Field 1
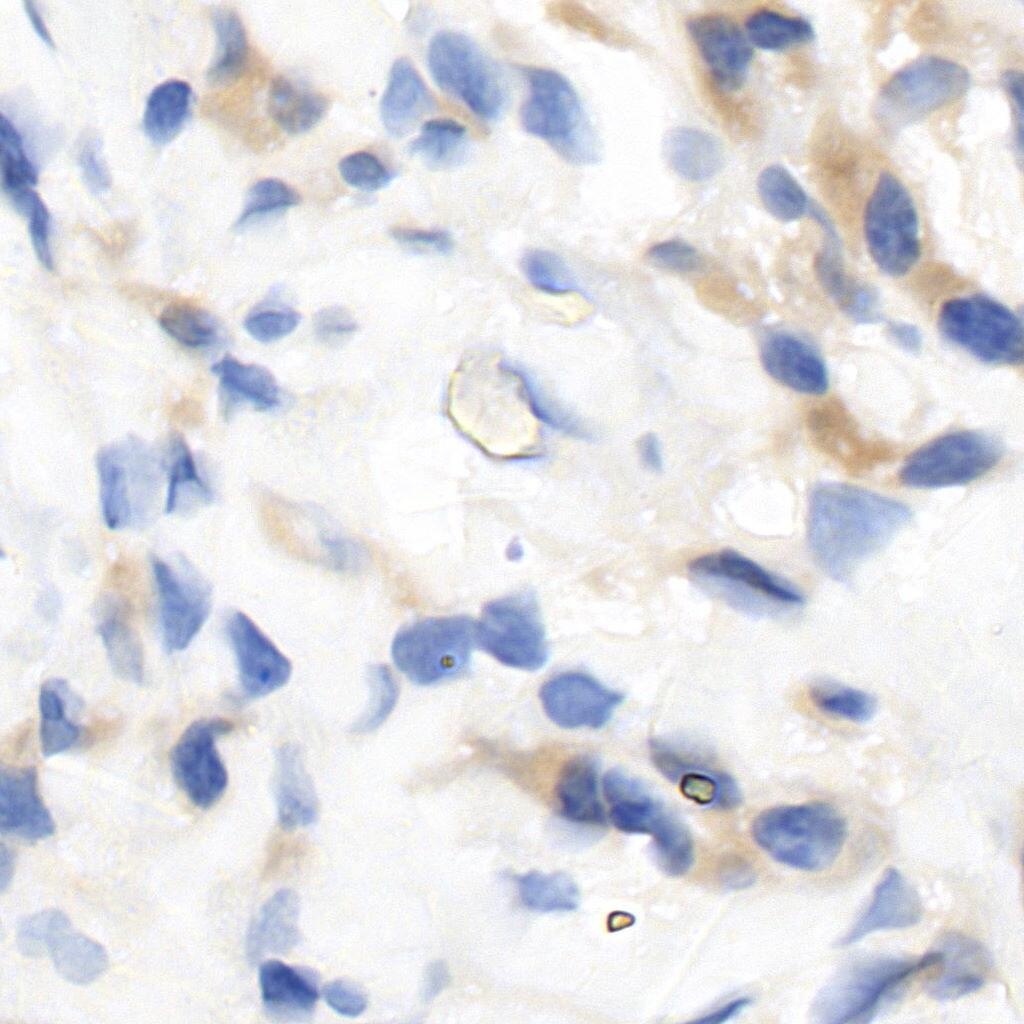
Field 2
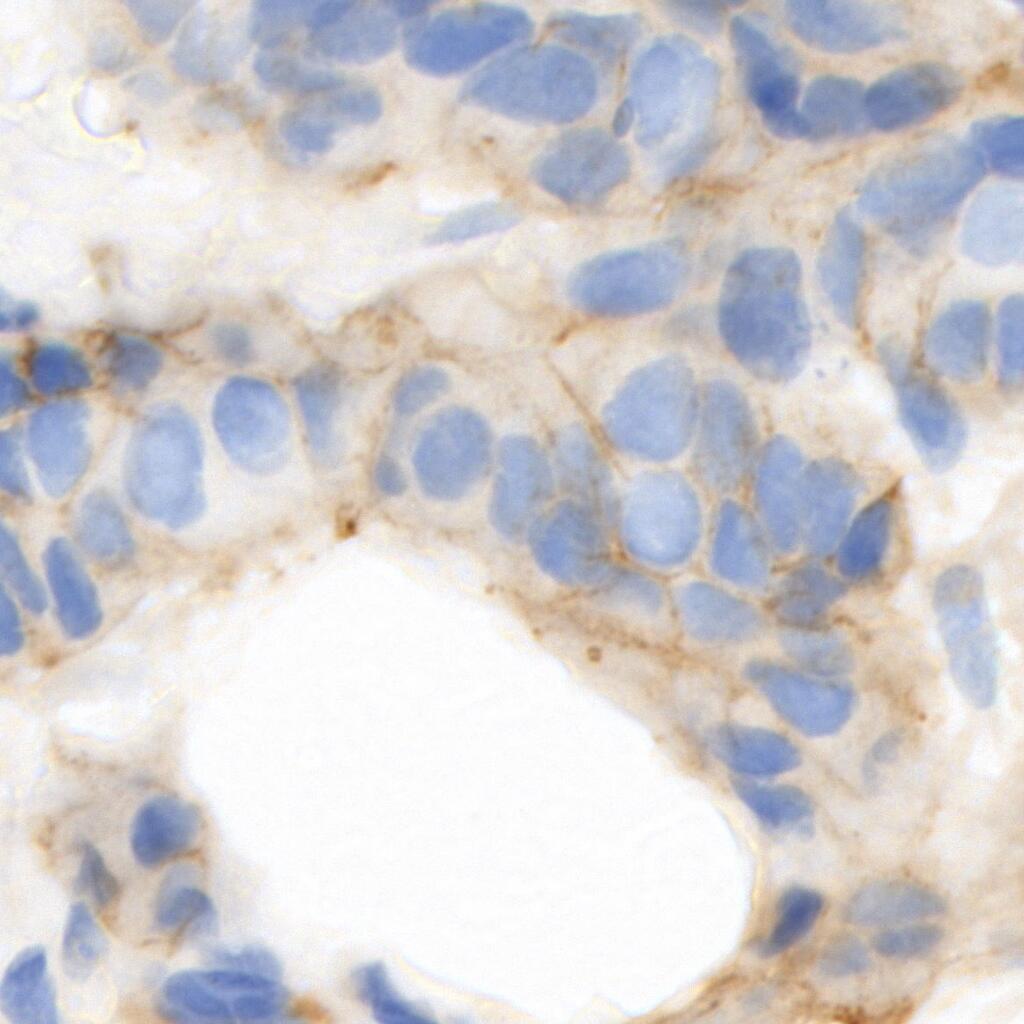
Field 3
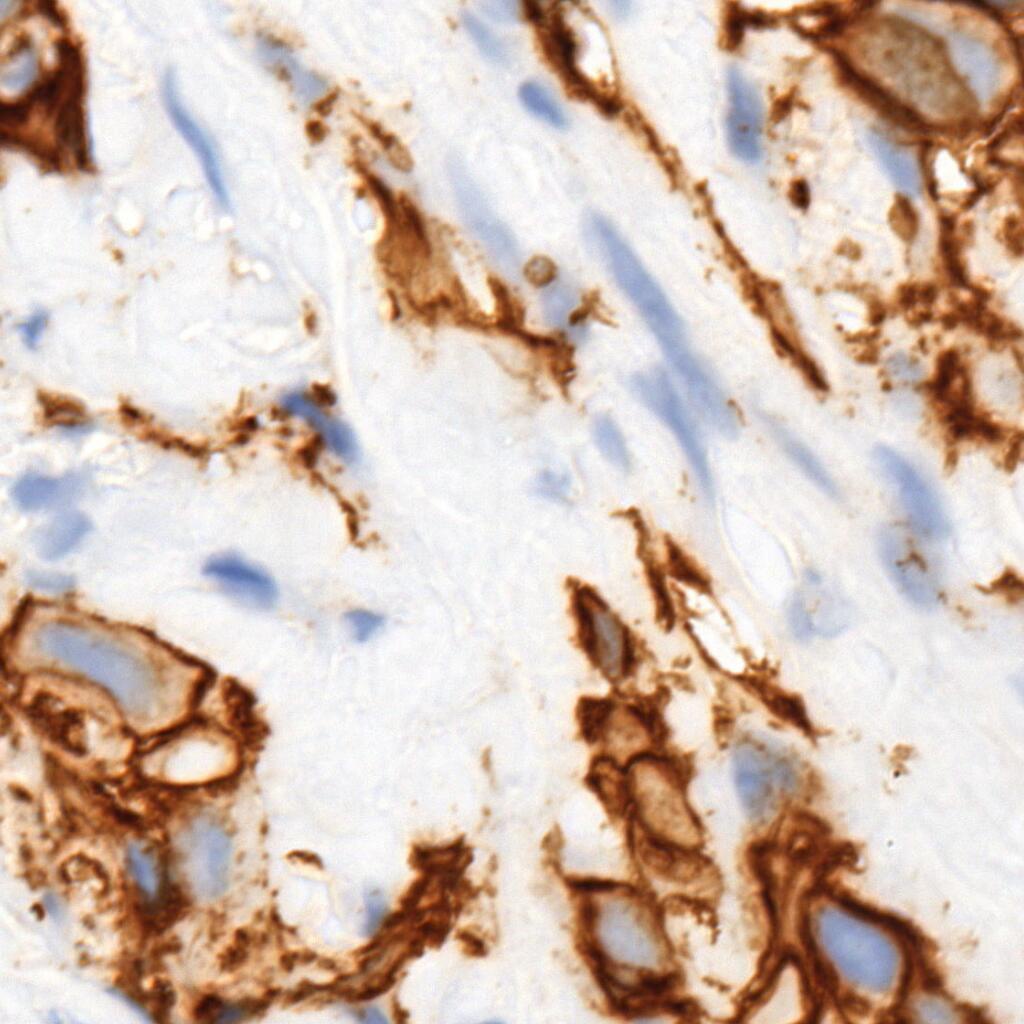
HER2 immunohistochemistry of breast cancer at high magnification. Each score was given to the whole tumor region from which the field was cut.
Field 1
HER2 score of the region: 0, negative.
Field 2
The region is negative for HER2 by immunohistochemistry (score 1+).
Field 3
Region's HER2 IHC score: 3+, positive. This score means strong, complete circumferential membrane staining in more than 10% of tumor cells.